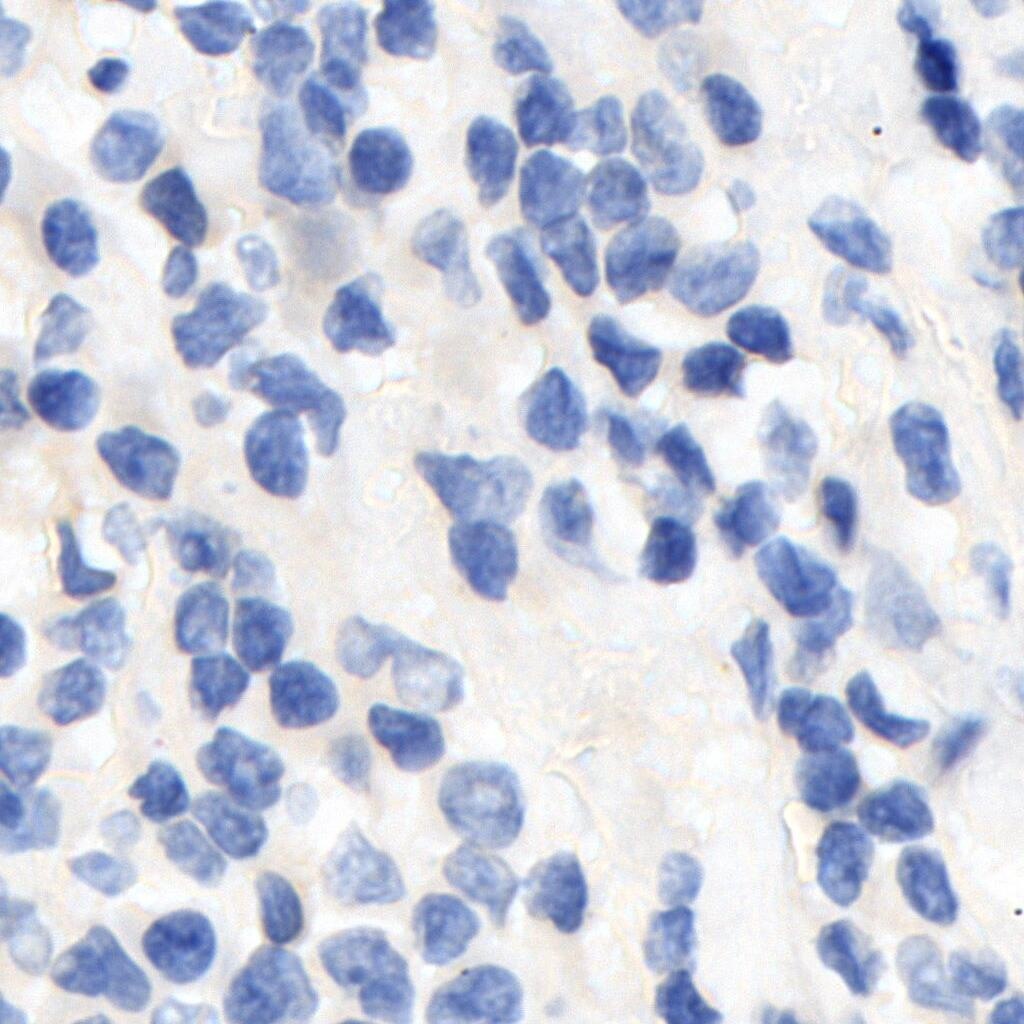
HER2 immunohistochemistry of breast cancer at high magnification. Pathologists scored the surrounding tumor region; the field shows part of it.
Region's HER2 IHC score: 0
Interpretation: negative